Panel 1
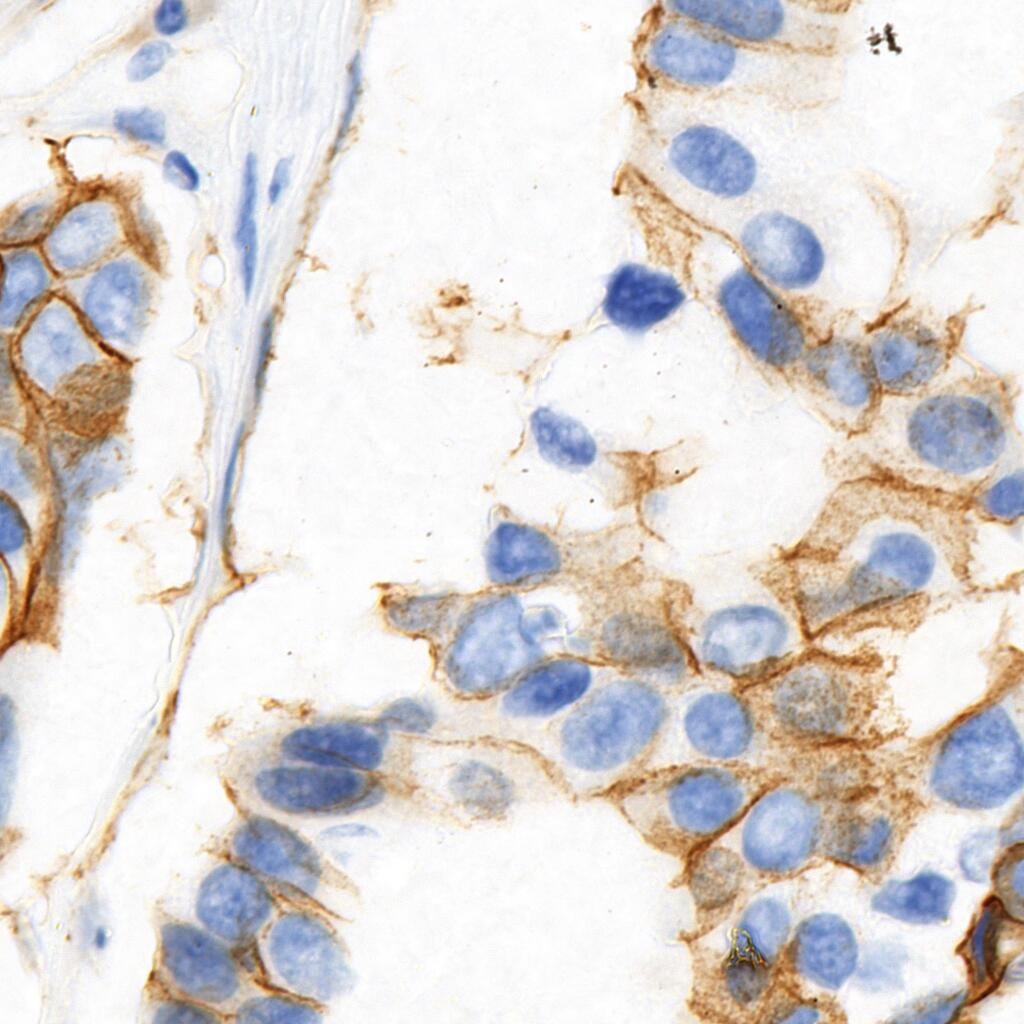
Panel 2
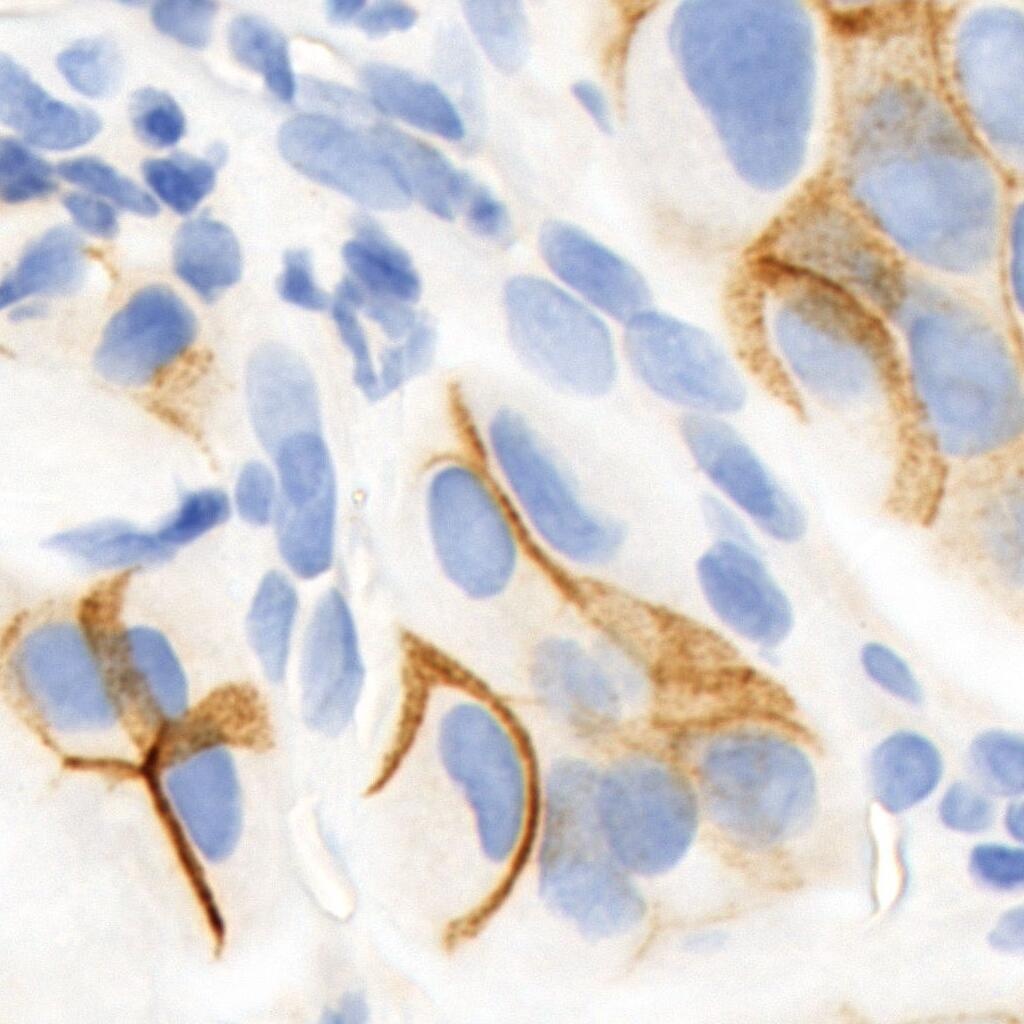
Breast cancer tissue stained for HER2.
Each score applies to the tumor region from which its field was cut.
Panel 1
The region scores 2+, a score defined as weak to moderate complete membrane staining in more than 10% of tumor cells. The result is equivocal. A patient's HER2 score is read over the whole tumor, not one field.
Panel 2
The region scores 2+, a score defined as weak to moderate circumferential membrane staining in over 10% of tumor cells. The result is equivocal.